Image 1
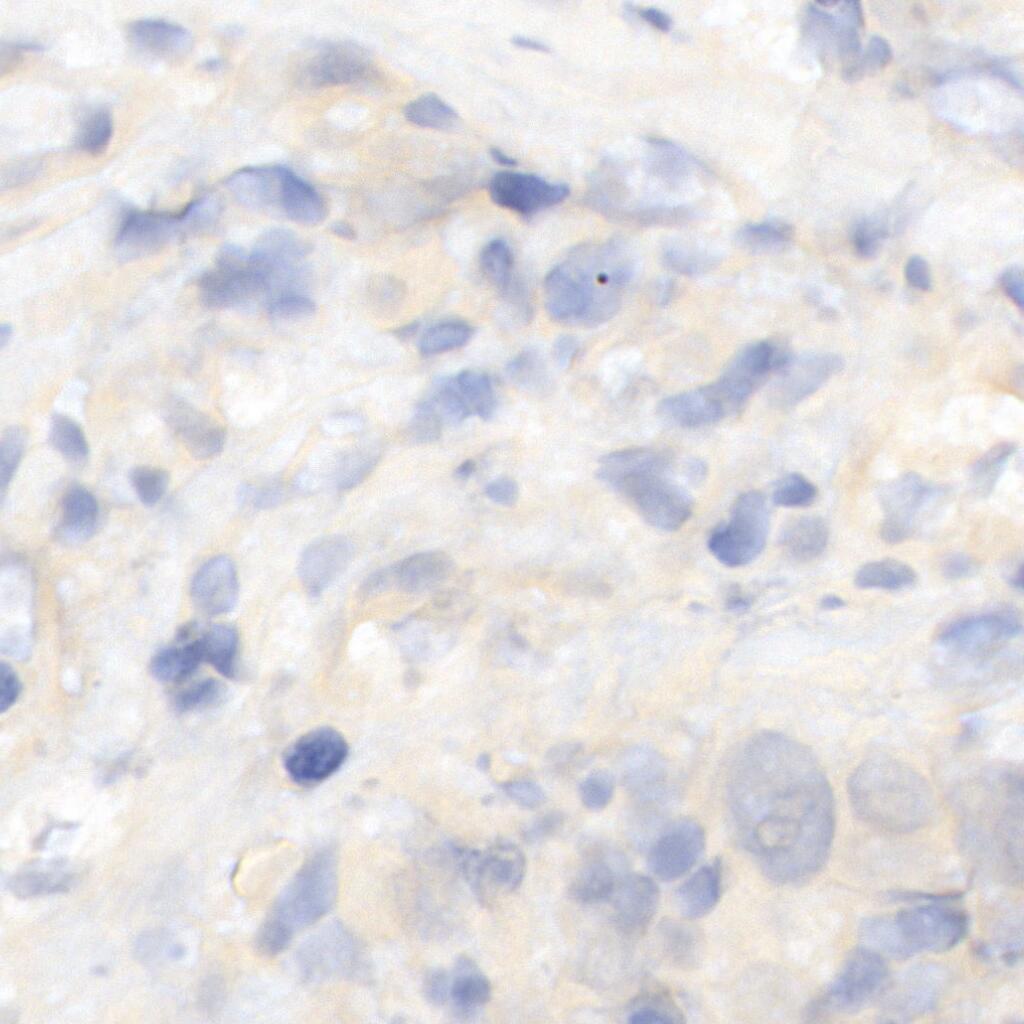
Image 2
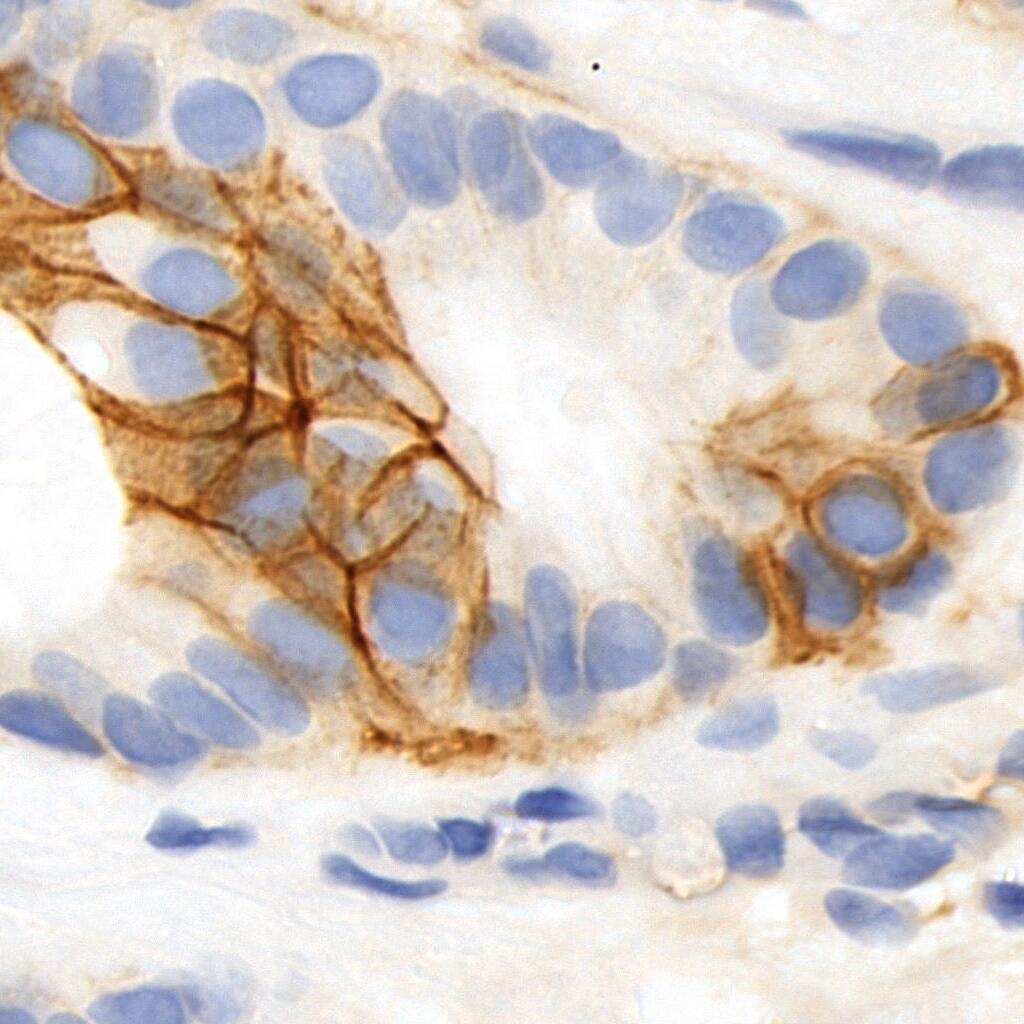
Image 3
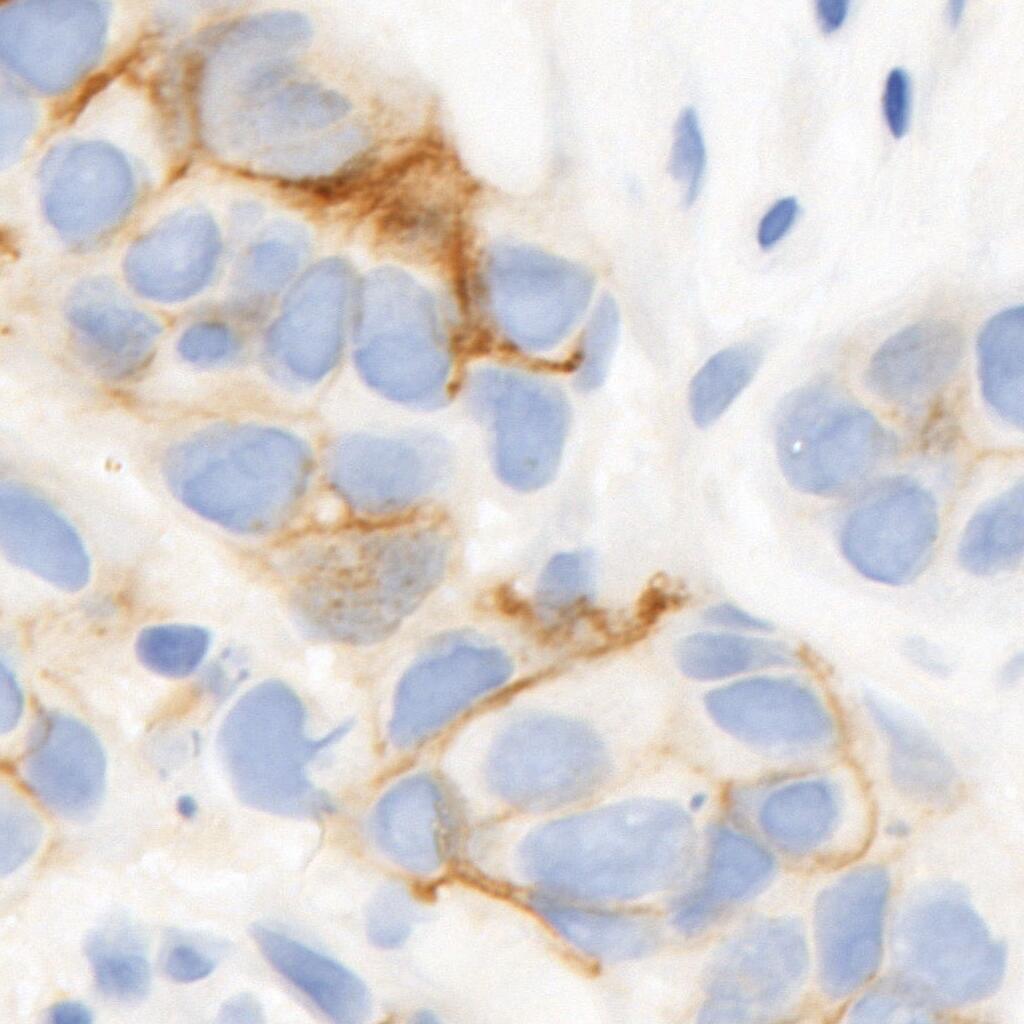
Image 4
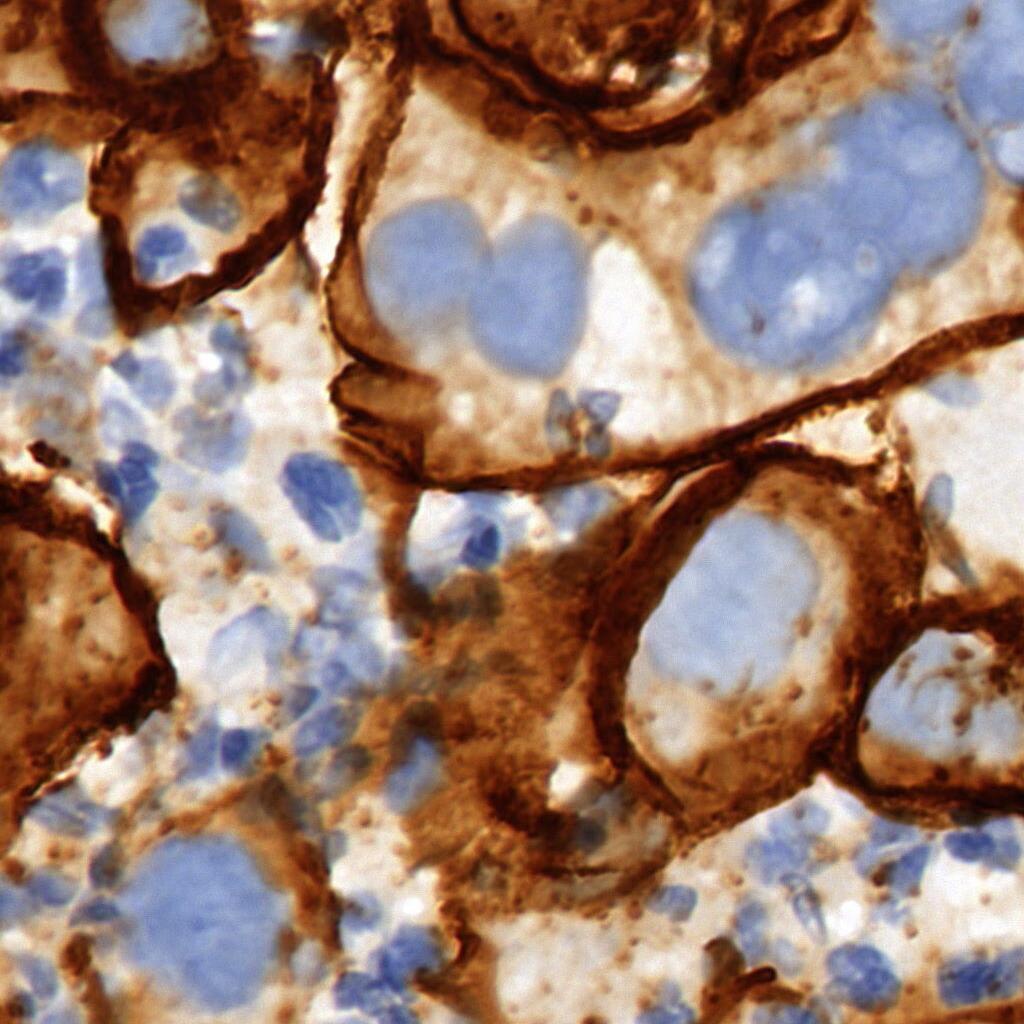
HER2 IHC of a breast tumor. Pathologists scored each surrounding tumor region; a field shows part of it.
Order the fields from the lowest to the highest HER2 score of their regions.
Image 1 (0), Image 3 (1+), Image 2 (2+), Image 4 (3+).
Image 1: negative.
Image 2: equivocal.
Image 3: negative.
Image 4: positive.